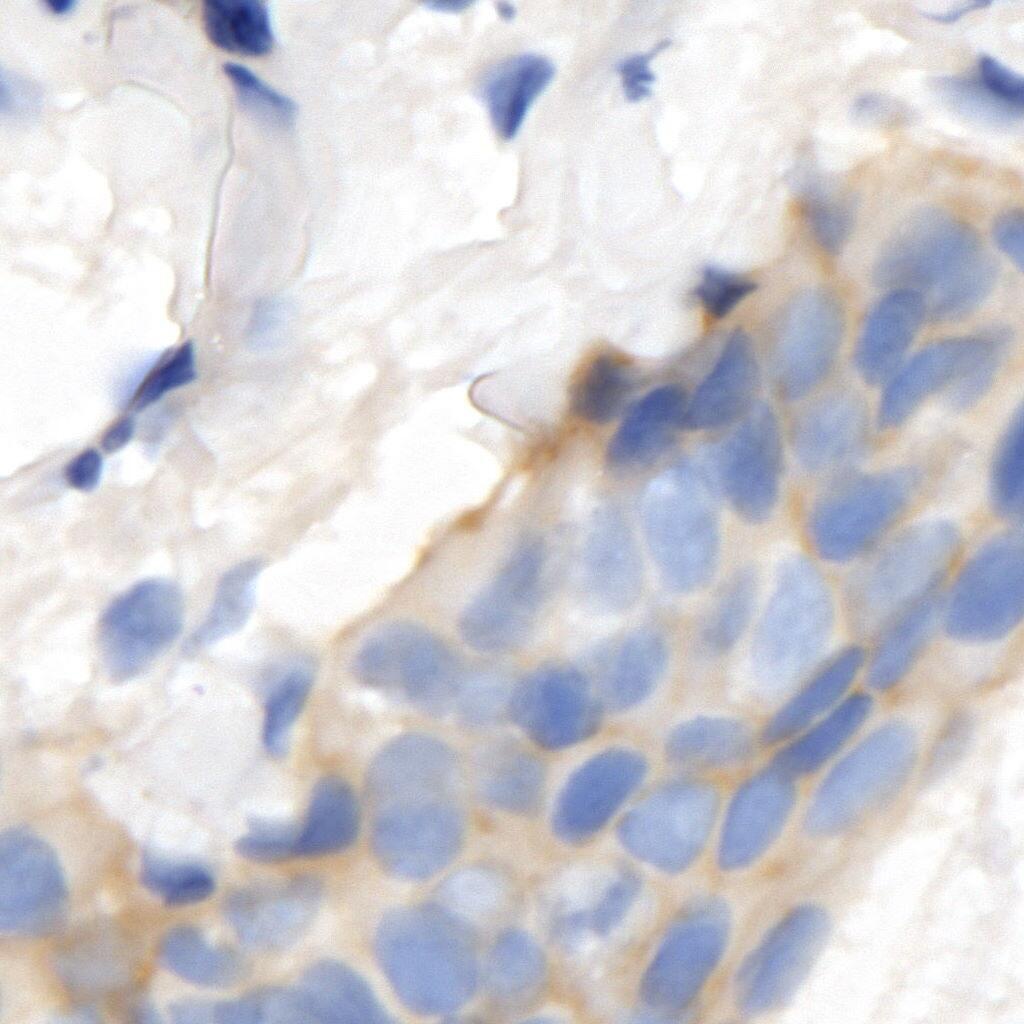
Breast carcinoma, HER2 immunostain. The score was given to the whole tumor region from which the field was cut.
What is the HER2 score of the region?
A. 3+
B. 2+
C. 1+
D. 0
C. 1+